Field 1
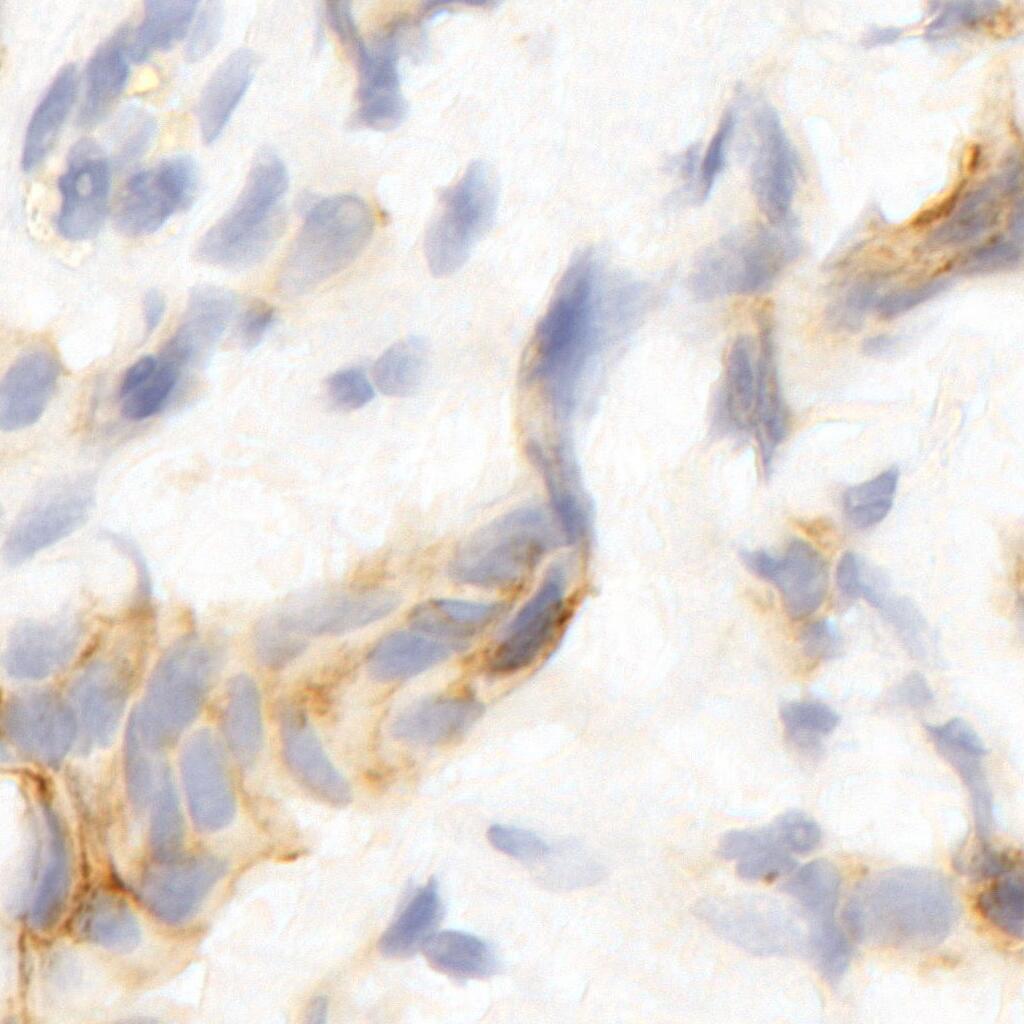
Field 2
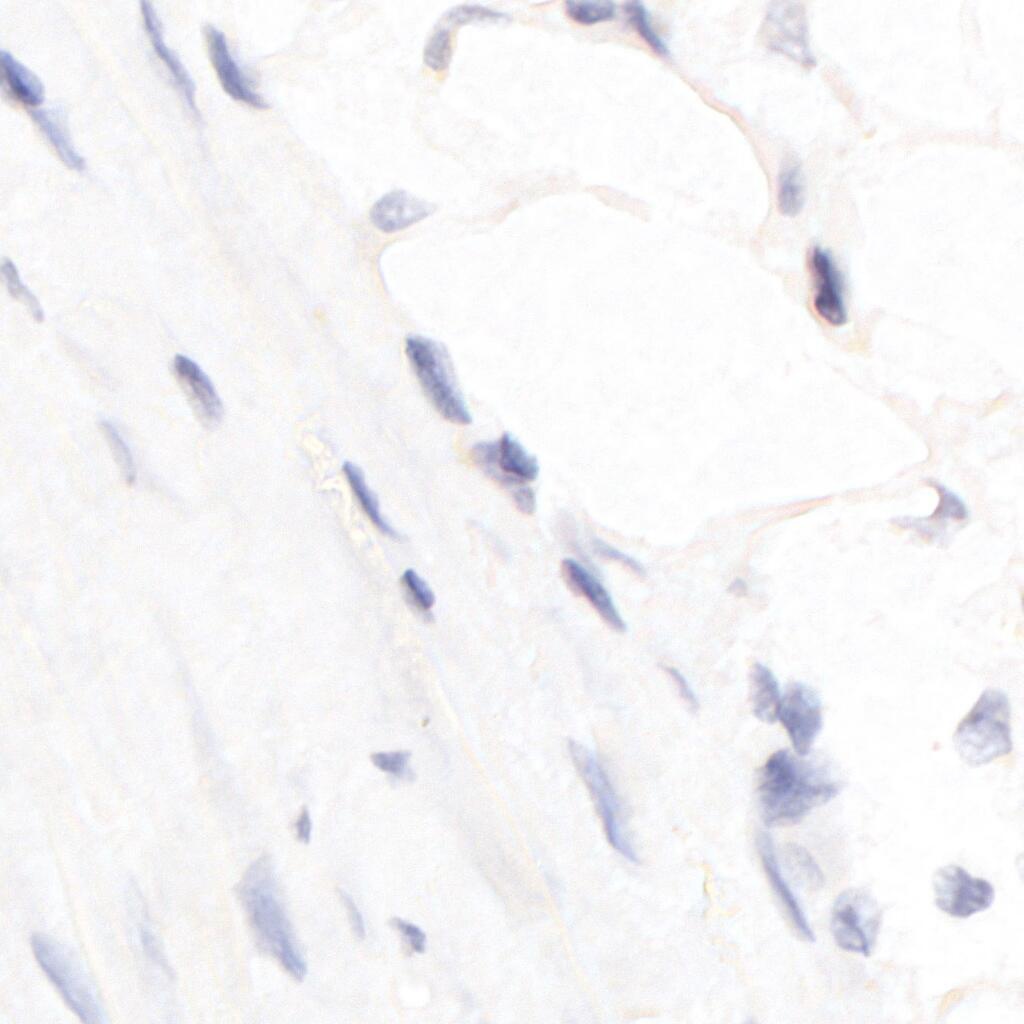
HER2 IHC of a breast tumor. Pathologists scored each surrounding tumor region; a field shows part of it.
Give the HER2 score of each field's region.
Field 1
HER2 score of the region: 1+, negative.
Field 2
The region is negative for HER2 by immunohistochemistry (score 0).